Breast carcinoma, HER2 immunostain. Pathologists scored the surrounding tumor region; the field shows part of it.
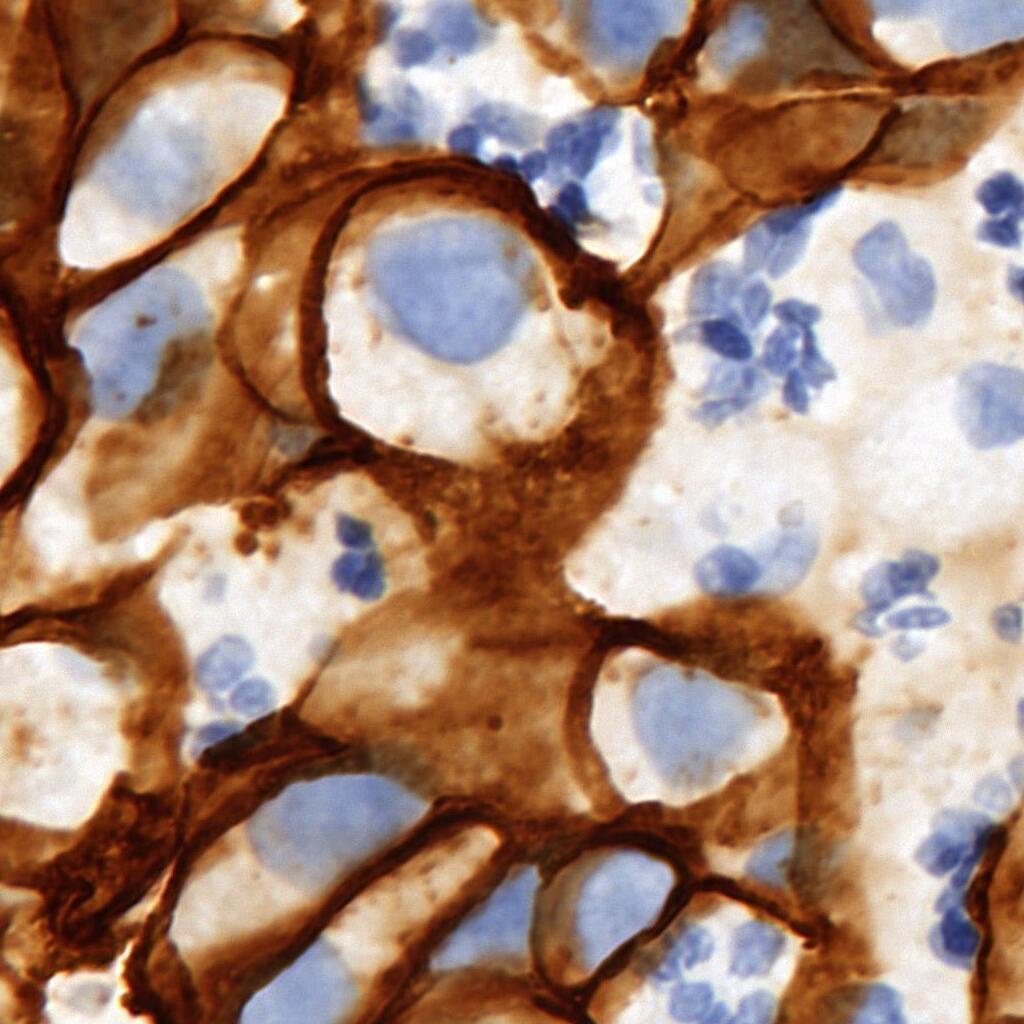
The region scores 3+, which is positive.